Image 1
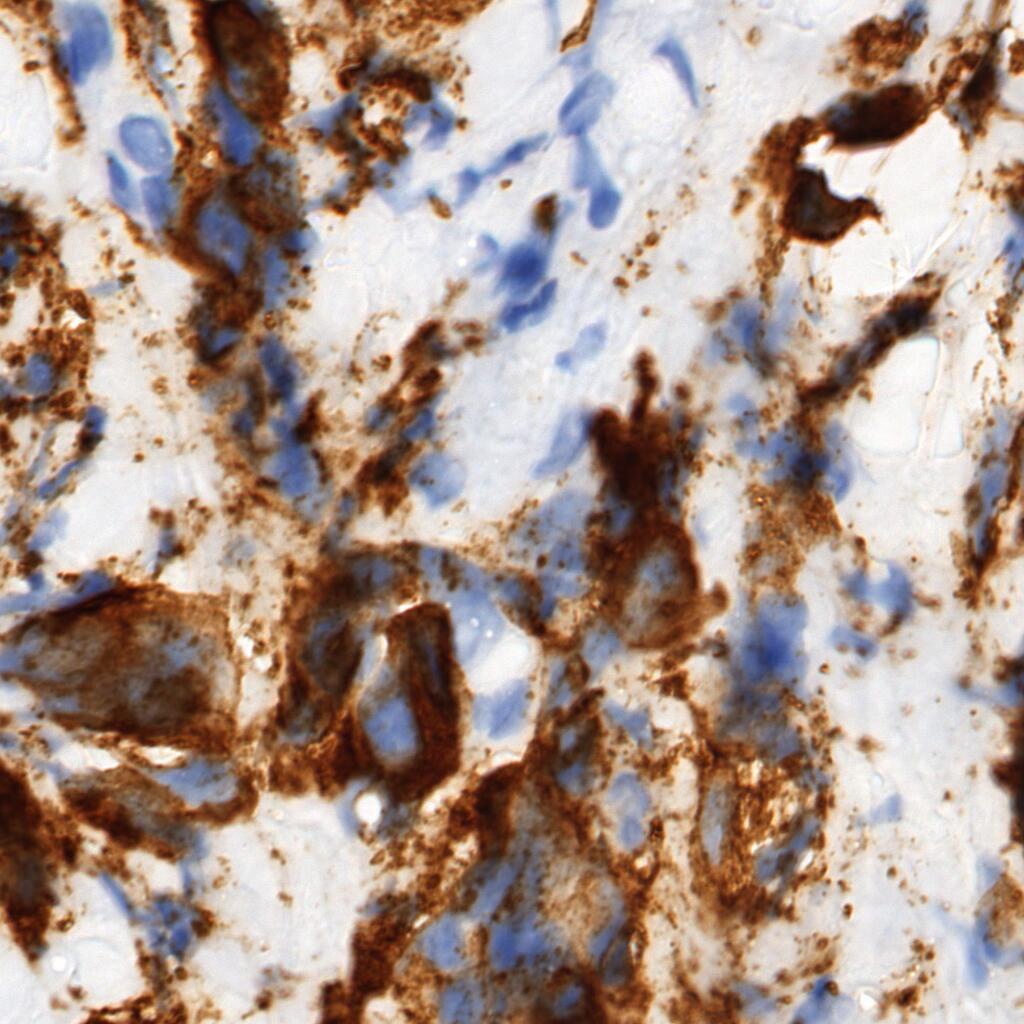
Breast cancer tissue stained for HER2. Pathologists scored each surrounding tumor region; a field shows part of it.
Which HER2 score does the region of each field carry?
The region scores 3+, which is positive.
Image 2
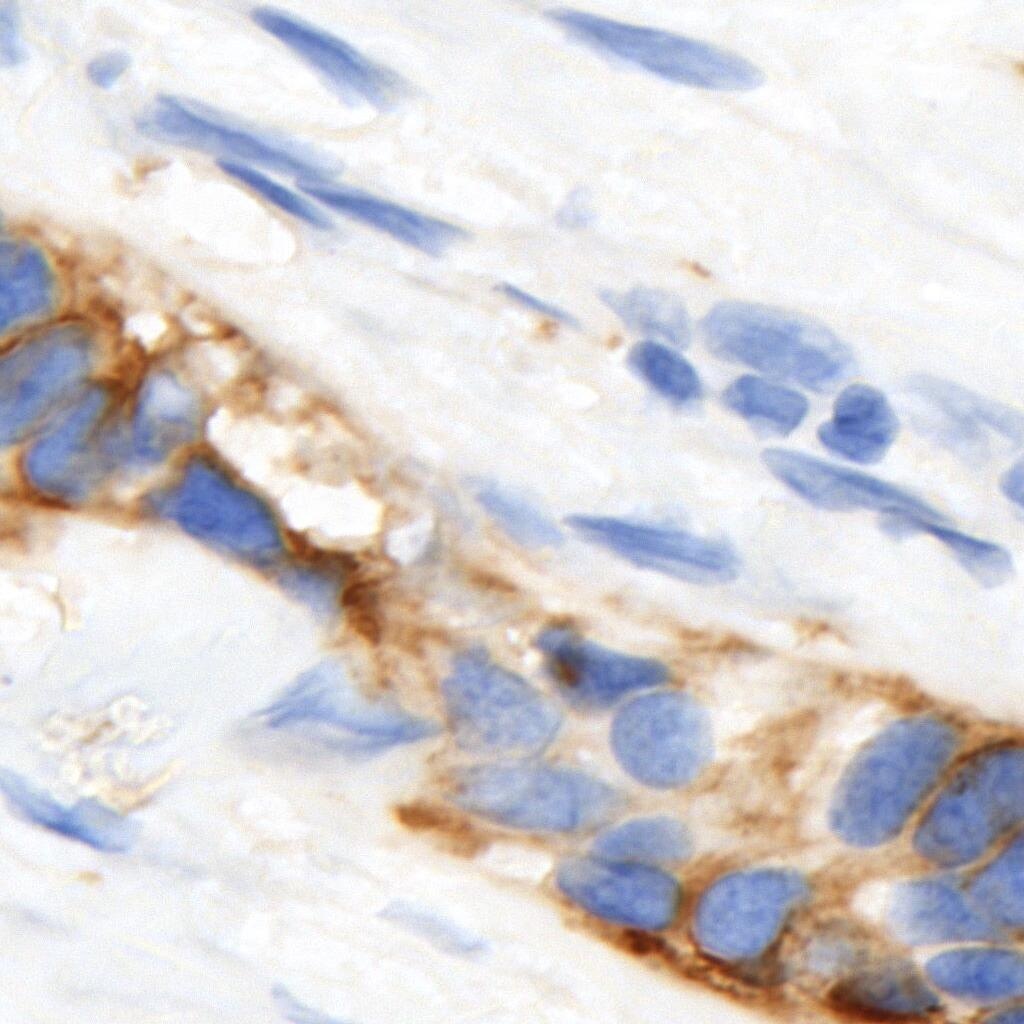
HER2 score of the region: 2+, equivocal.